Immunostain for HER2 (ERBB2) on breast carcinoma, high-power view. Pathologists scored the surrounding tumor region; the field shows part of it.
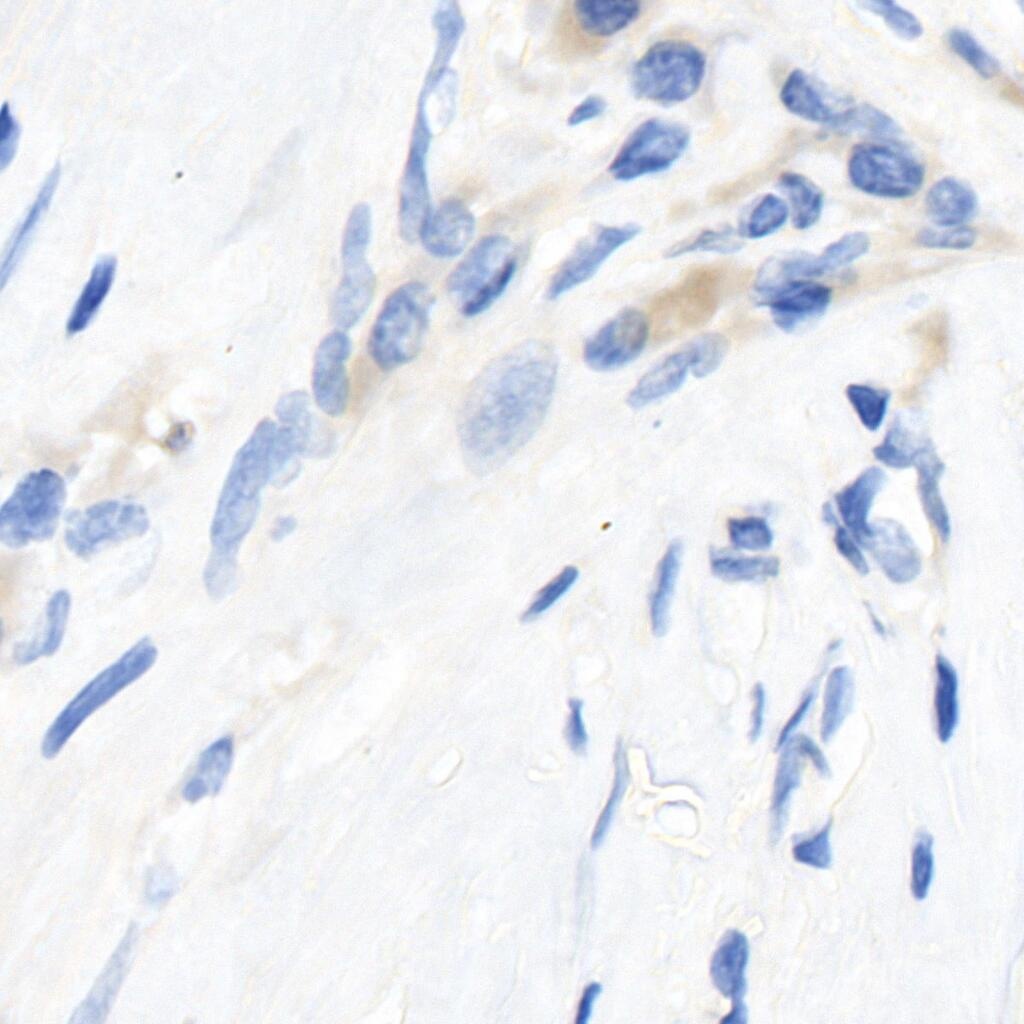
Region's HER2 IHC score: 0, negative.